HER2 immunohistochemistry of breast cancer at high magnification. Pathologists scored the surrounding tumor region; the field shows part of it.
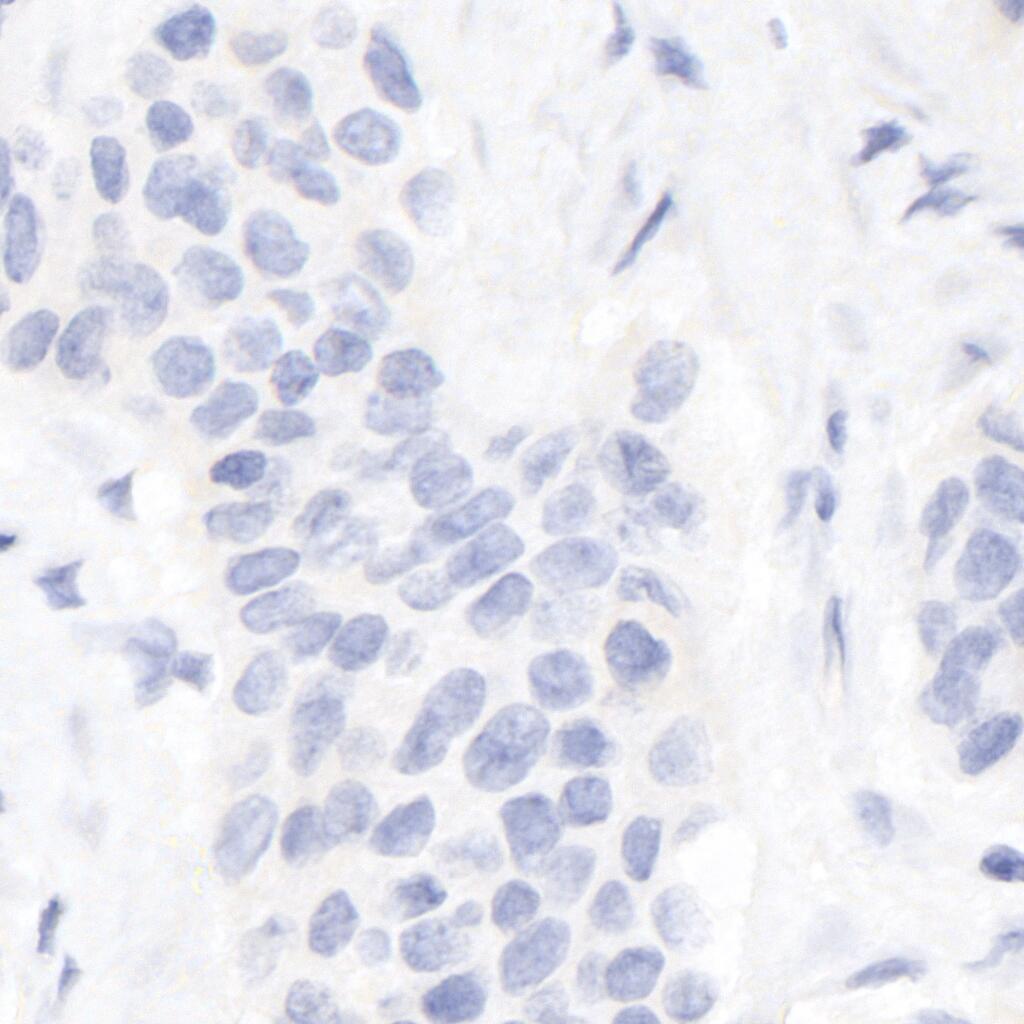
The region scores 0, which is negative.